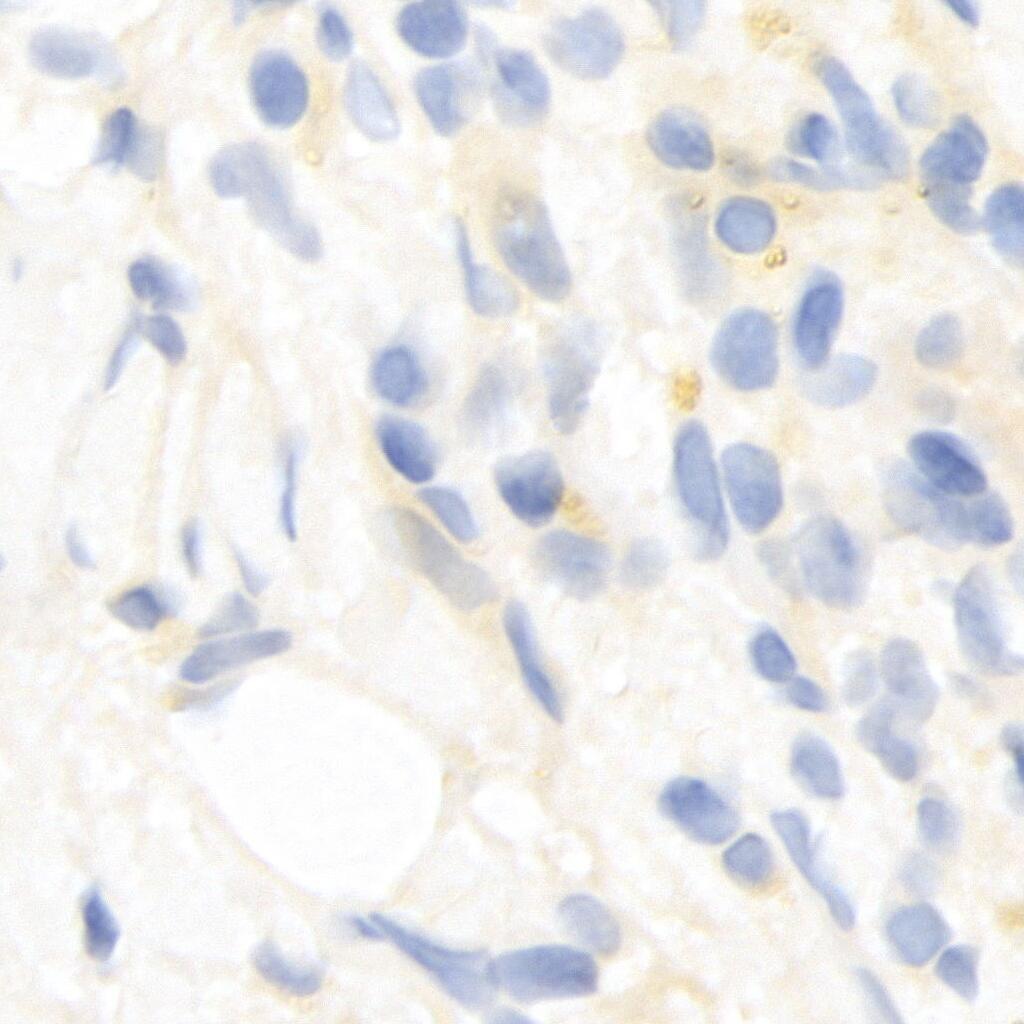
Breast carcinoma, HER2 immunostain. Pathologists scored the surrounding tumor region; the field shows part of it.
The region is negative for HER2 by immunohistochemistry (score 0).